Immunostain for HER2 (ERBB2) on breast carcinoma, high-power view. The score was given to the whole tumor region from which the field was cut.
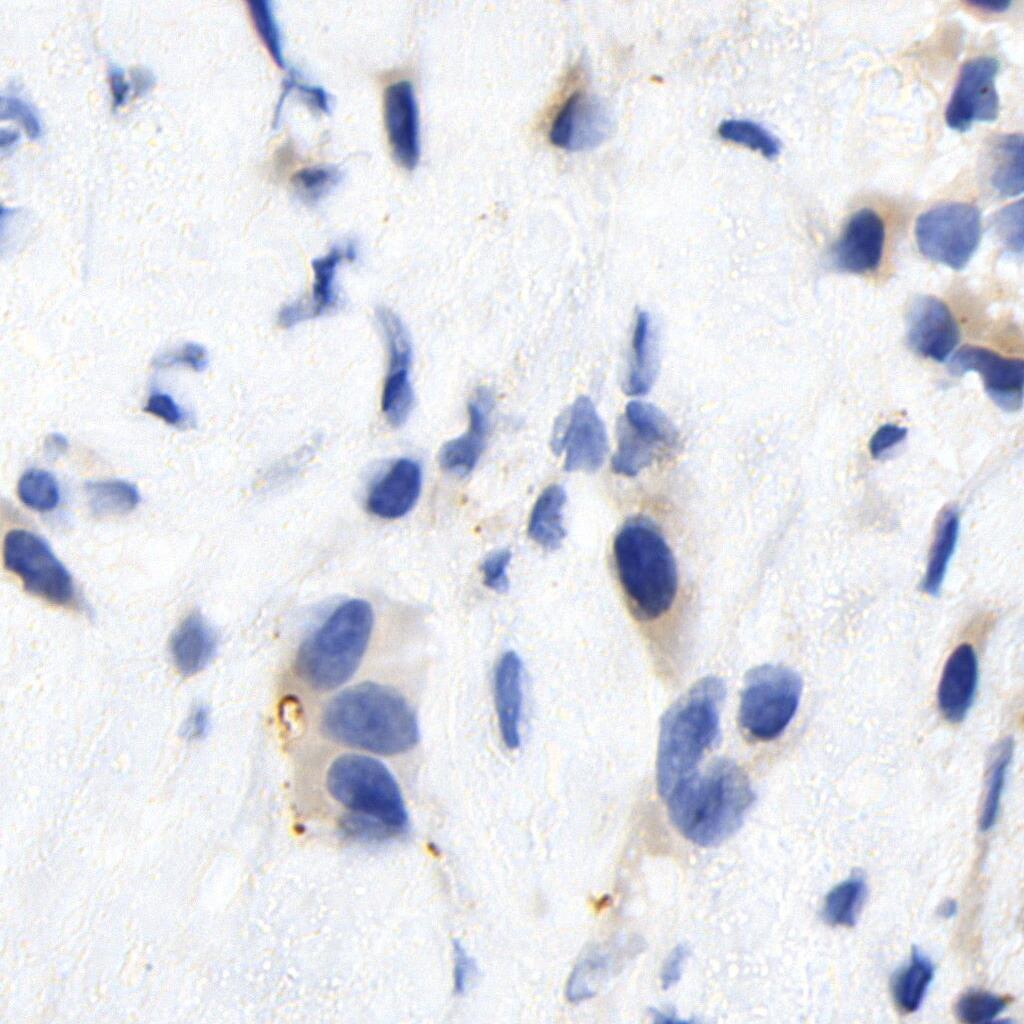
Region's HER2 IHC score: 0 (negative).